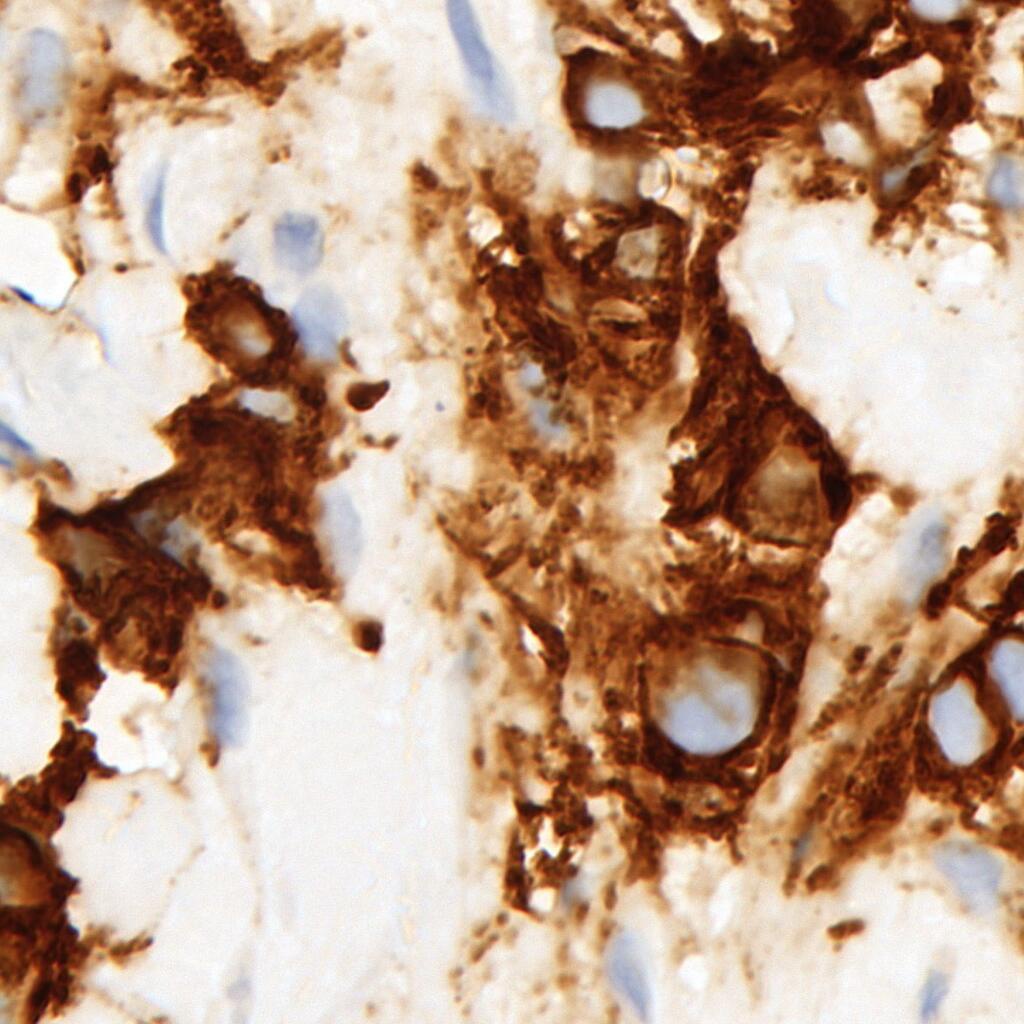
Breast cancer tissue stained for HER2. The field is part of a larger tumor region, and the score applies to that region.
IHC score of the tumor region: 3+, positive.